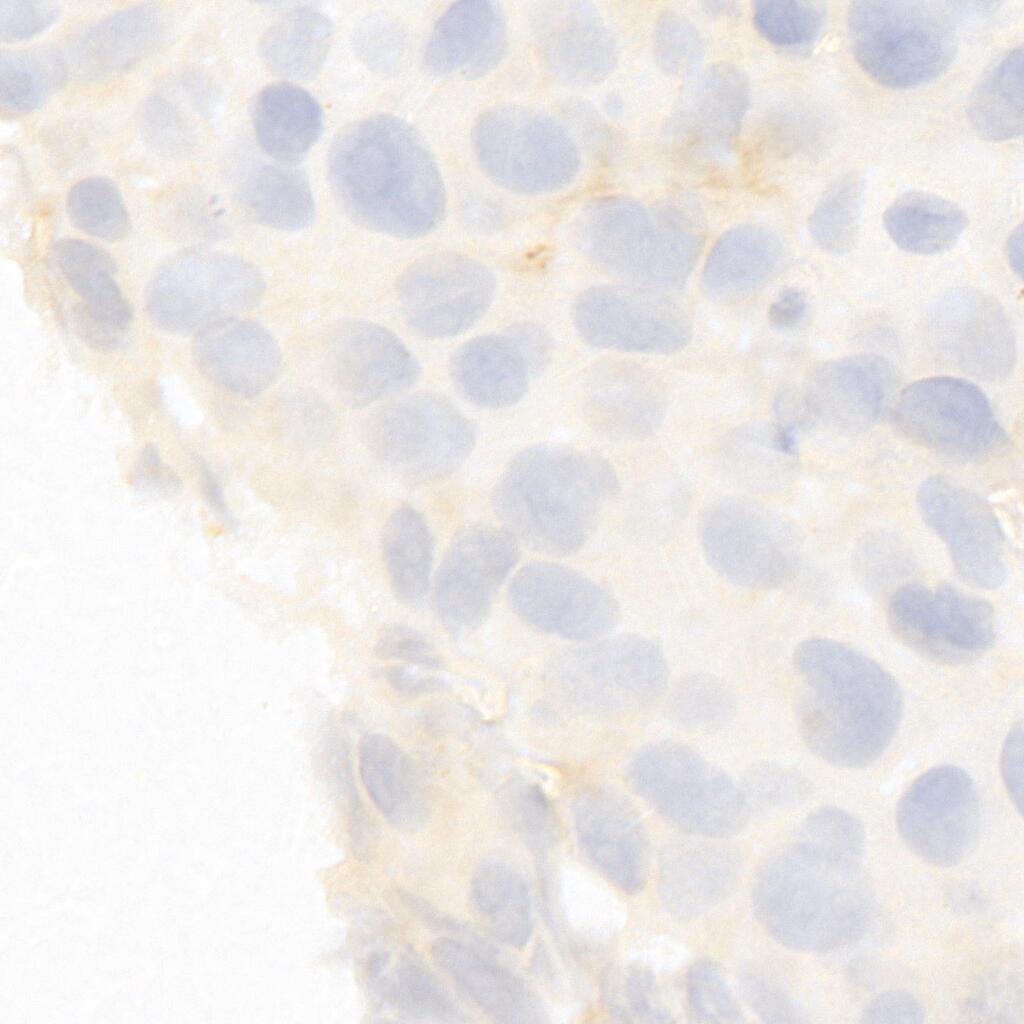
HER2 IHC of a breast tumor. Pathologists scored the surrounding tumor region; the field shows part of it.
IHC score of the tumor region: 0
Interpretation: negative